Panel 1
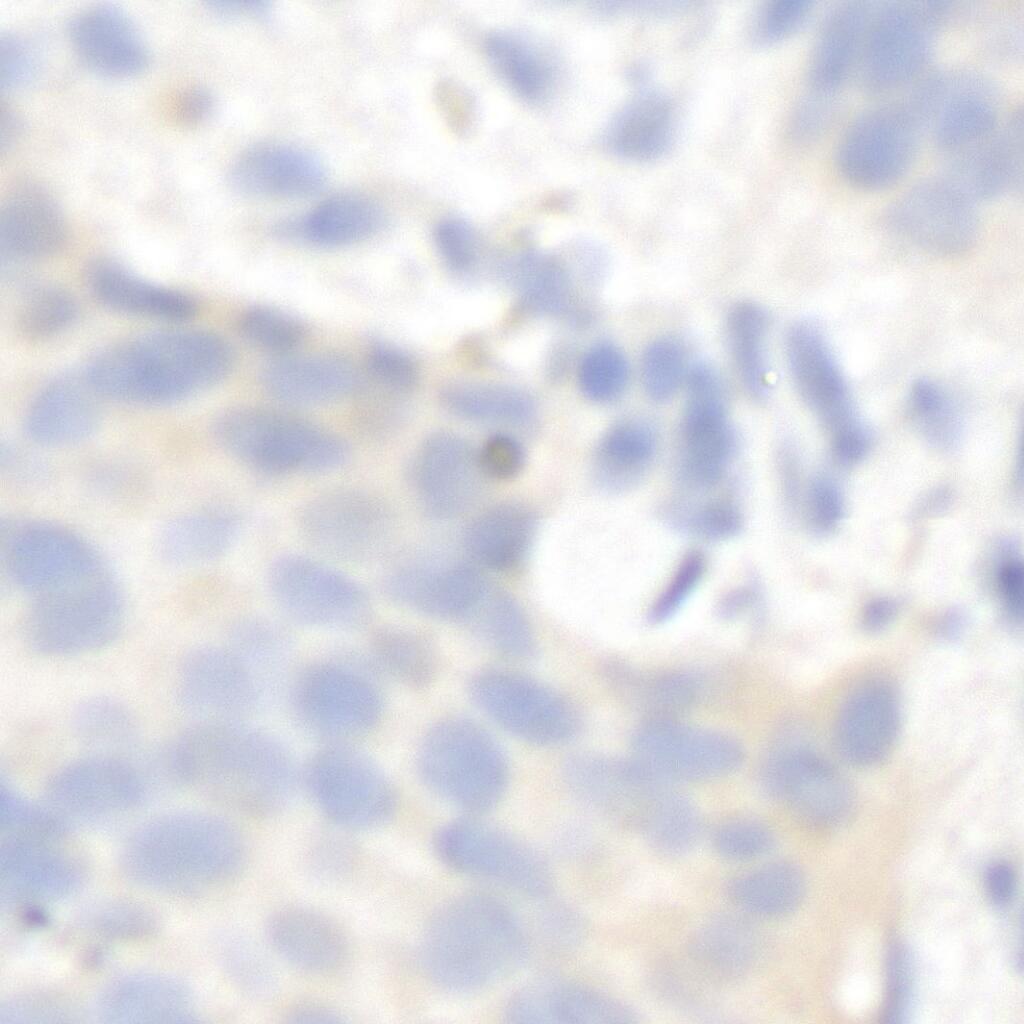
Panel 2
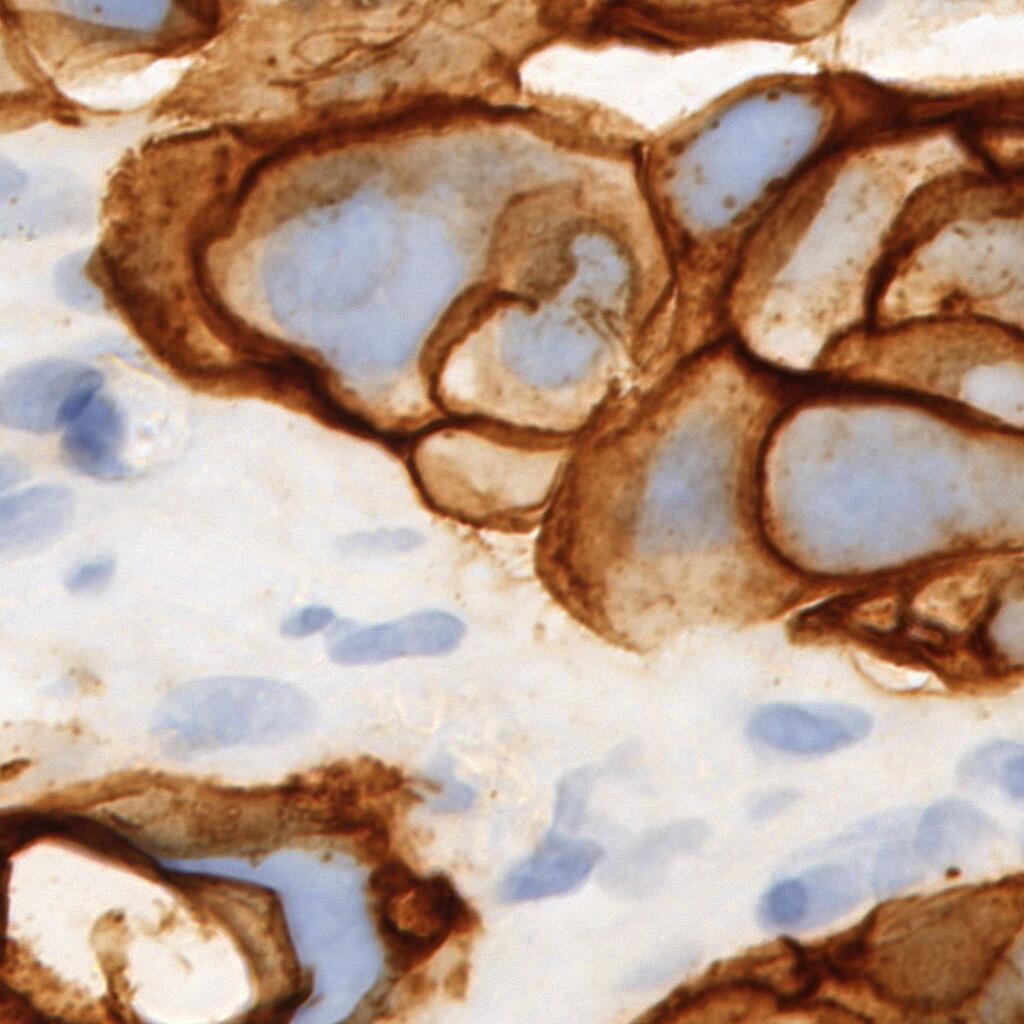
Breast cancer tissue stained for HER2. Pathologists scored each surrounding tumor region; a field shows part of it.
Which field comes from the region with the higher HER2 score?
The region of Panel 2 (3+) scores higher than the region of Panel 1 (0).
Panel 1: negative.
Panel 2: positive.